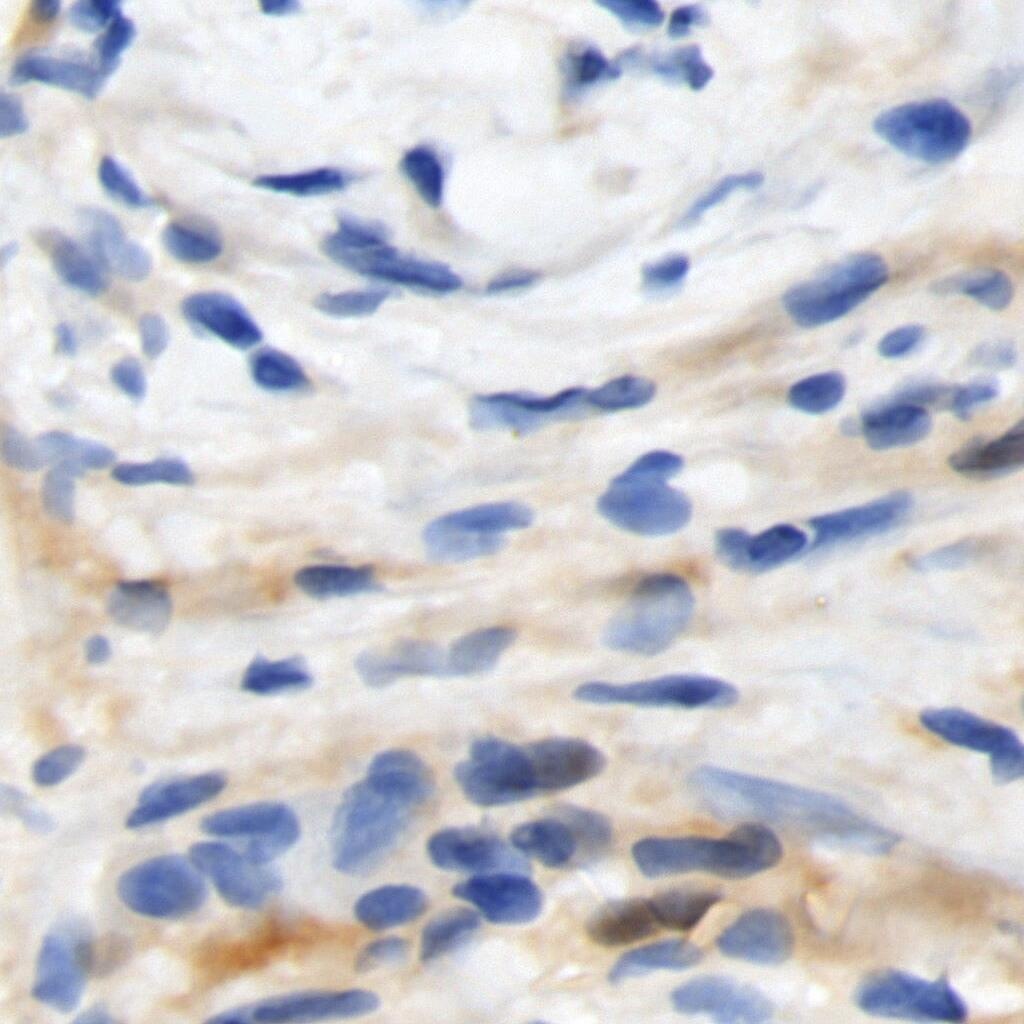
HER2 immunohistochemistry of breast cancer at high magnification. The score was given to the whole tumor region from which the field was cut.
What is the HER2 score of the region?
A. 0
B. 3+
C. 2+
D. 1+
A. 0